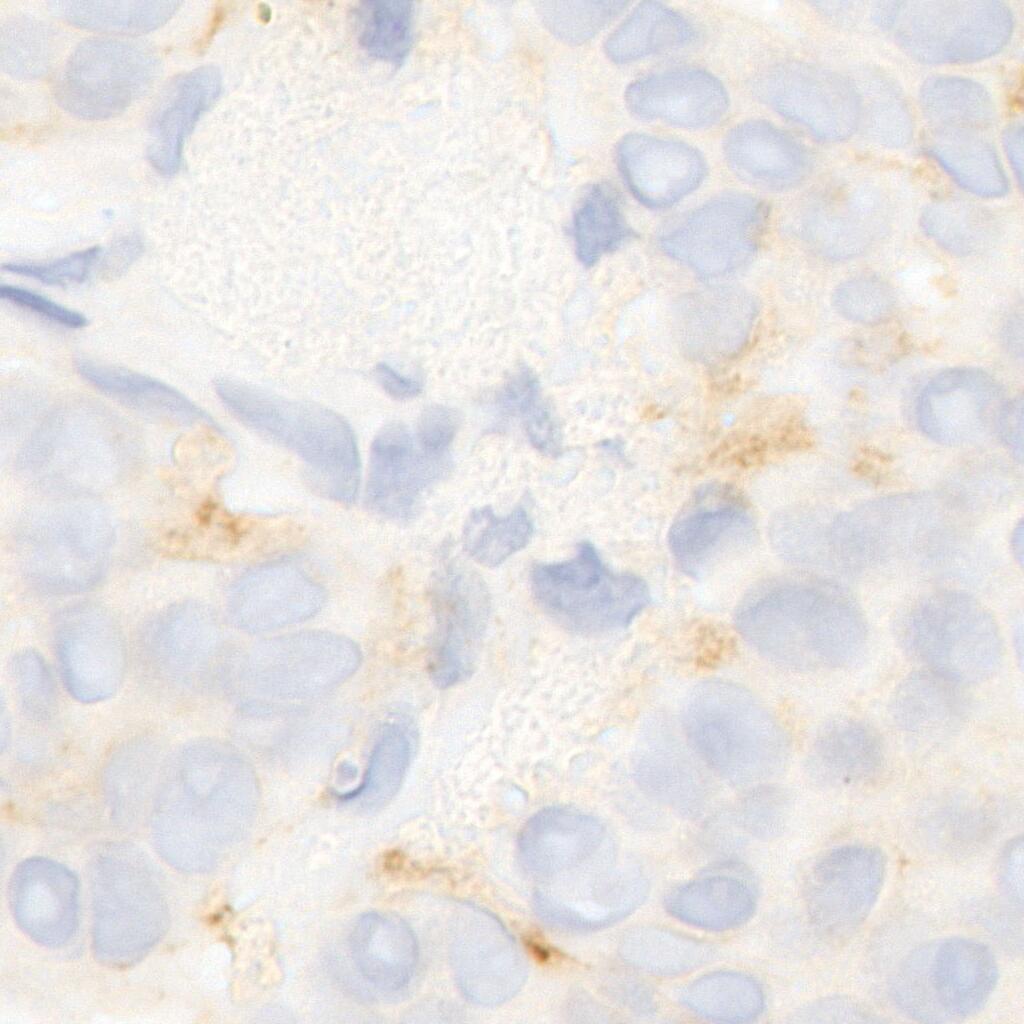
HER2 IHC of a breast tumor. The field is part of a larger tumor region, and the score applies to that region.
Region's HER2 IHC score: 0
Interpretation: negative